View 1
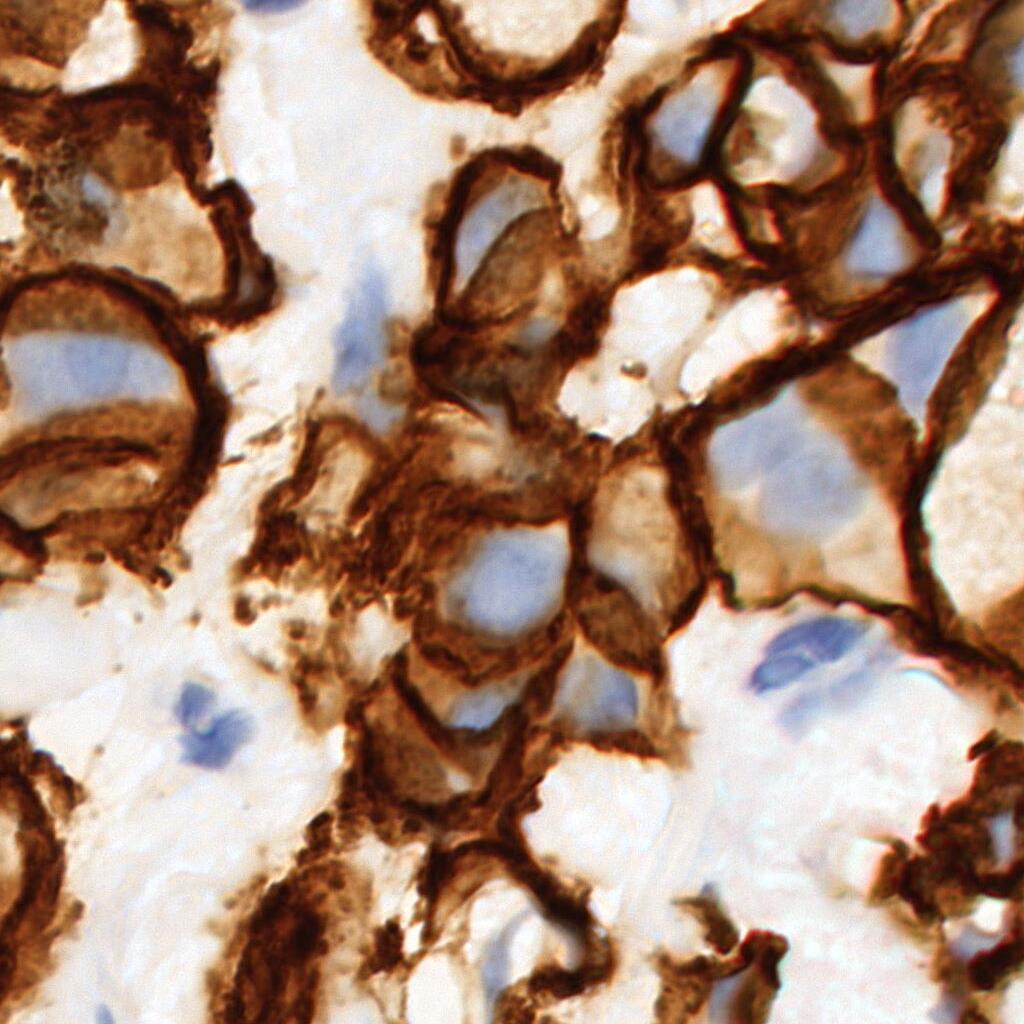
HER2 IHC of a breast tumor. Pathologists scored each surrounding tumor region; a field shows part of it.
Region's HER2 IHC score: 3+
Interpretation: positive
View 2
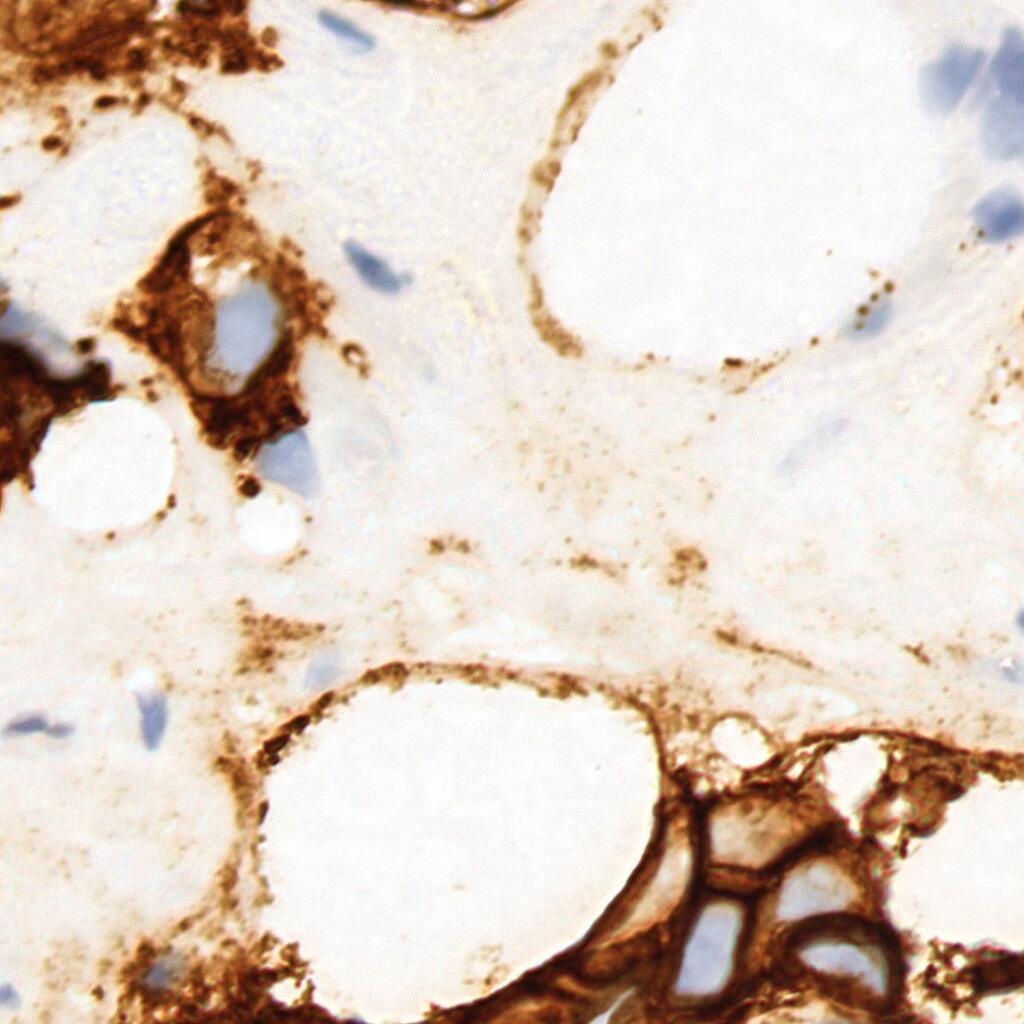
HER2 score of the region: 3+
Interpretation: positive